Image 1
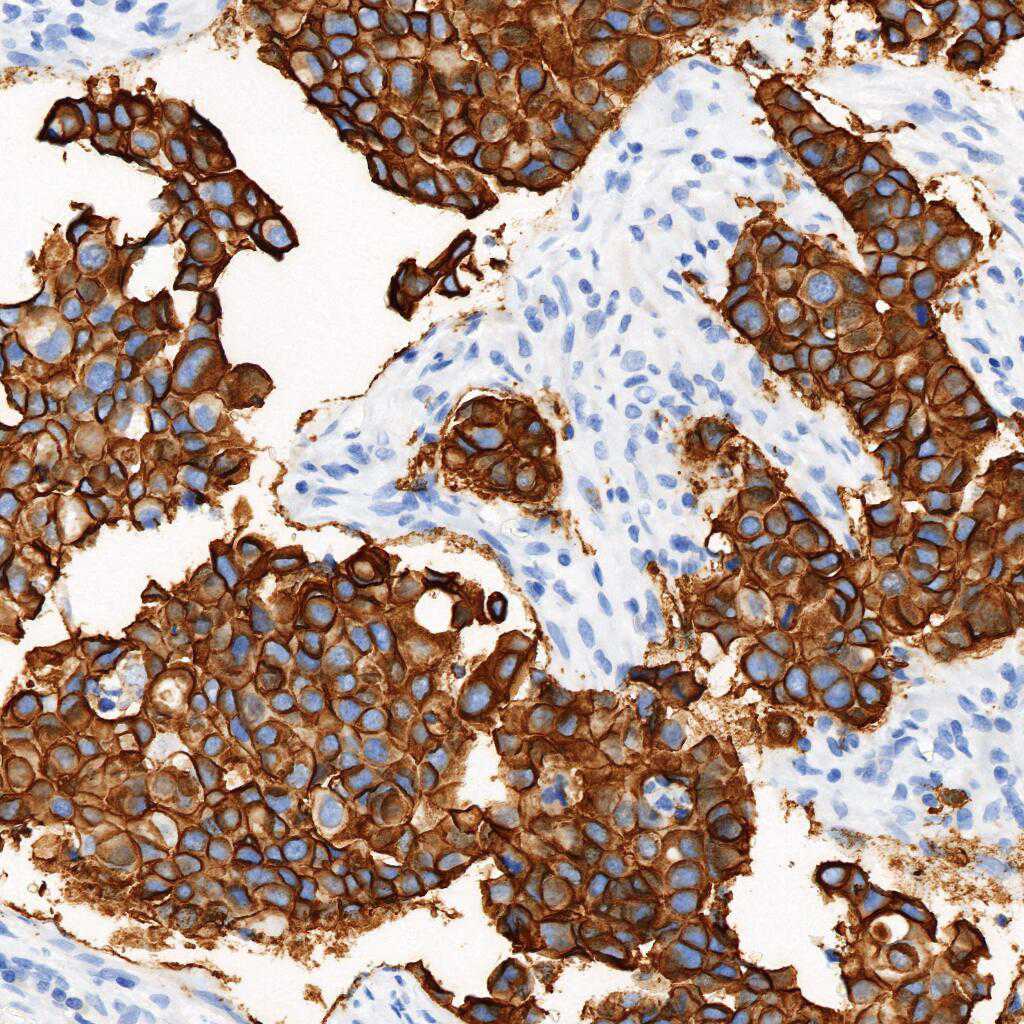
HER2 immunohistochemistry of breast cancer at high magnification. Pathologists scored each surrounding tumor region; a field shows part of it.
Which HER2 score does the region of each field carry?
The region is positive for HER2 by immunohistochemistry (score 3+).
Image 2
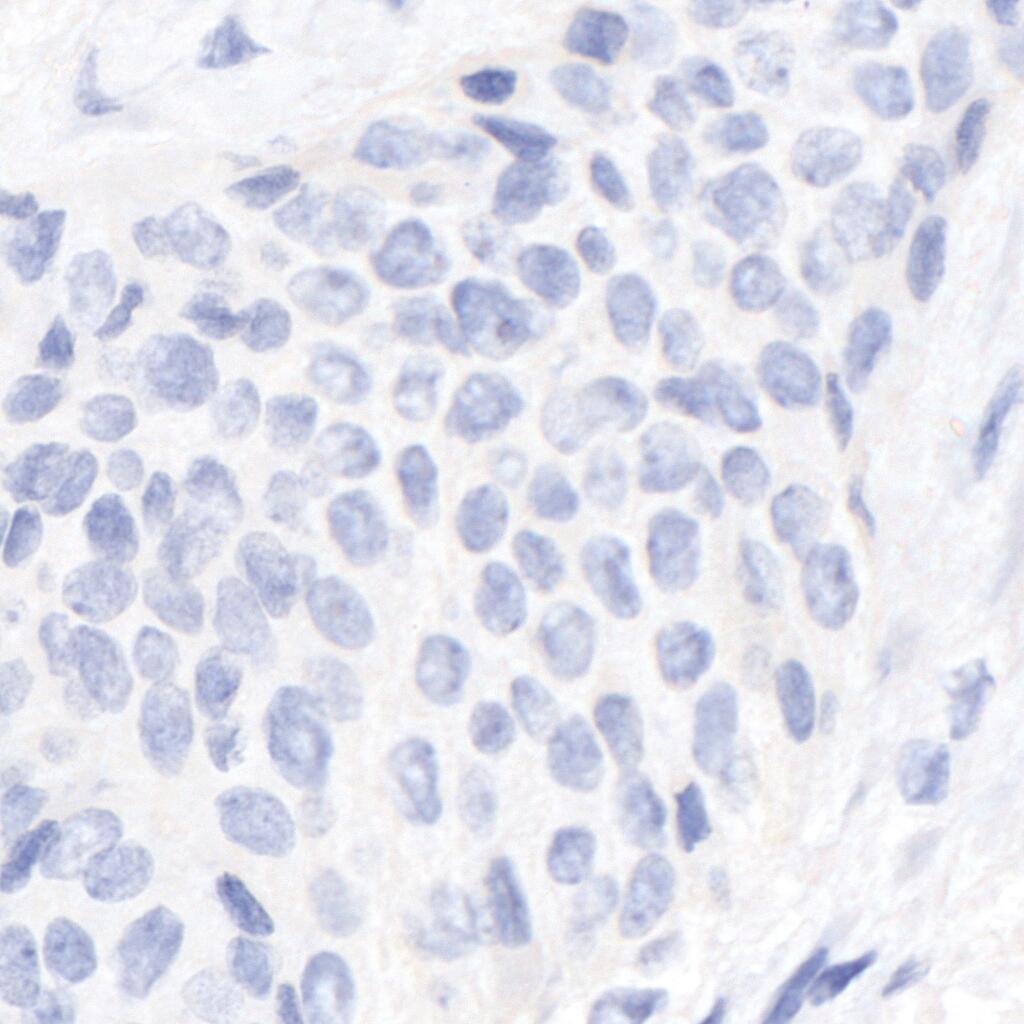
The region scores 0, which is negative.